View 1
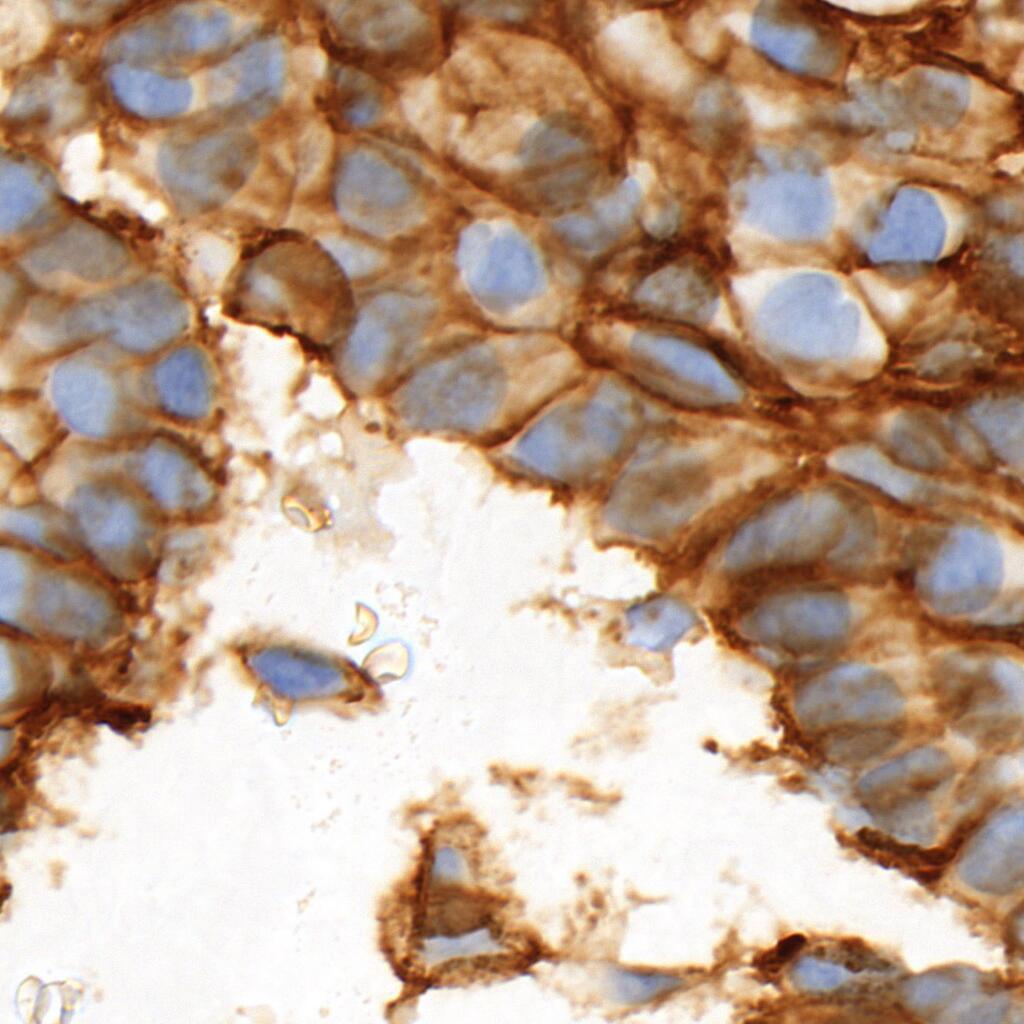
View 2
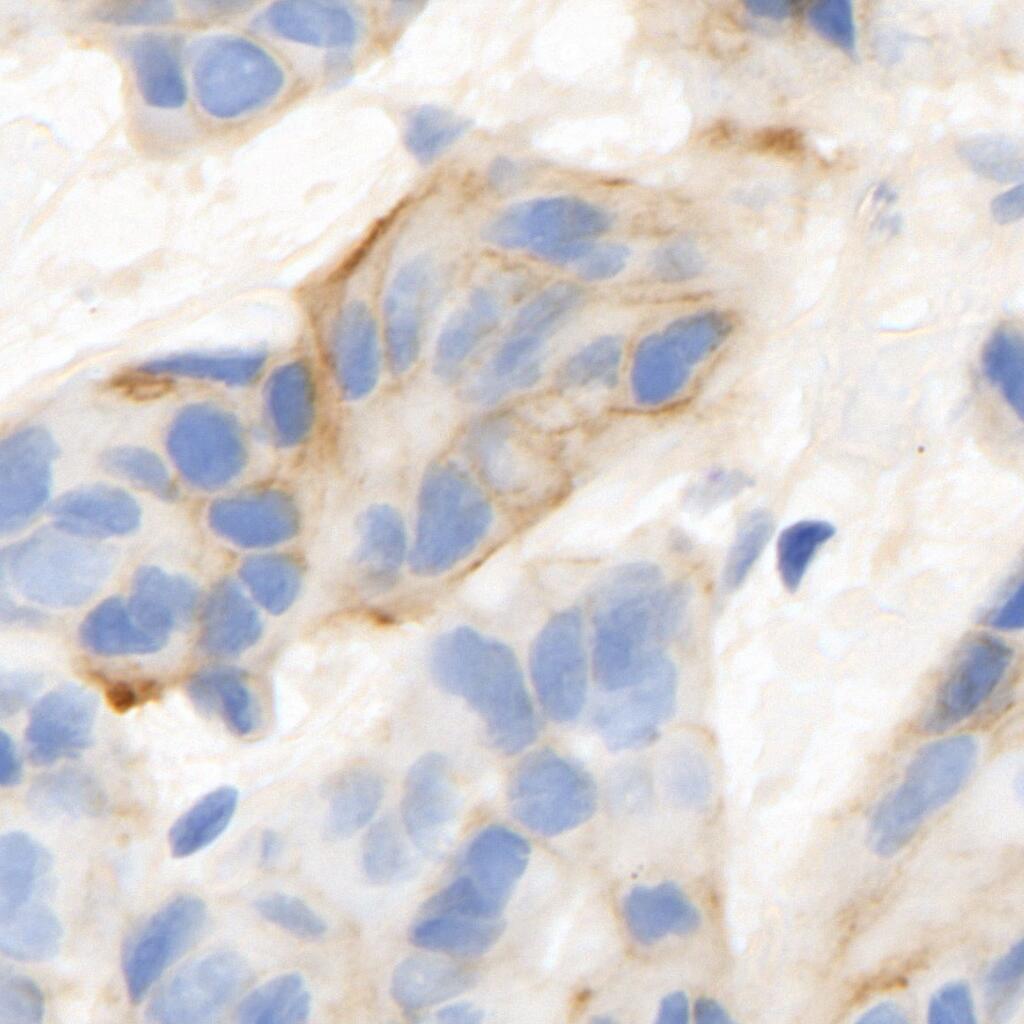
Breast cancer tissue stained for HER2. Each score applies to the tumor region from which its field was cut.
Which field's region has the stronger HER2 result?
The region of View 1 (3+) scores higher than the region of View 2 (1+).
View 1: positive.
View 2: negative.